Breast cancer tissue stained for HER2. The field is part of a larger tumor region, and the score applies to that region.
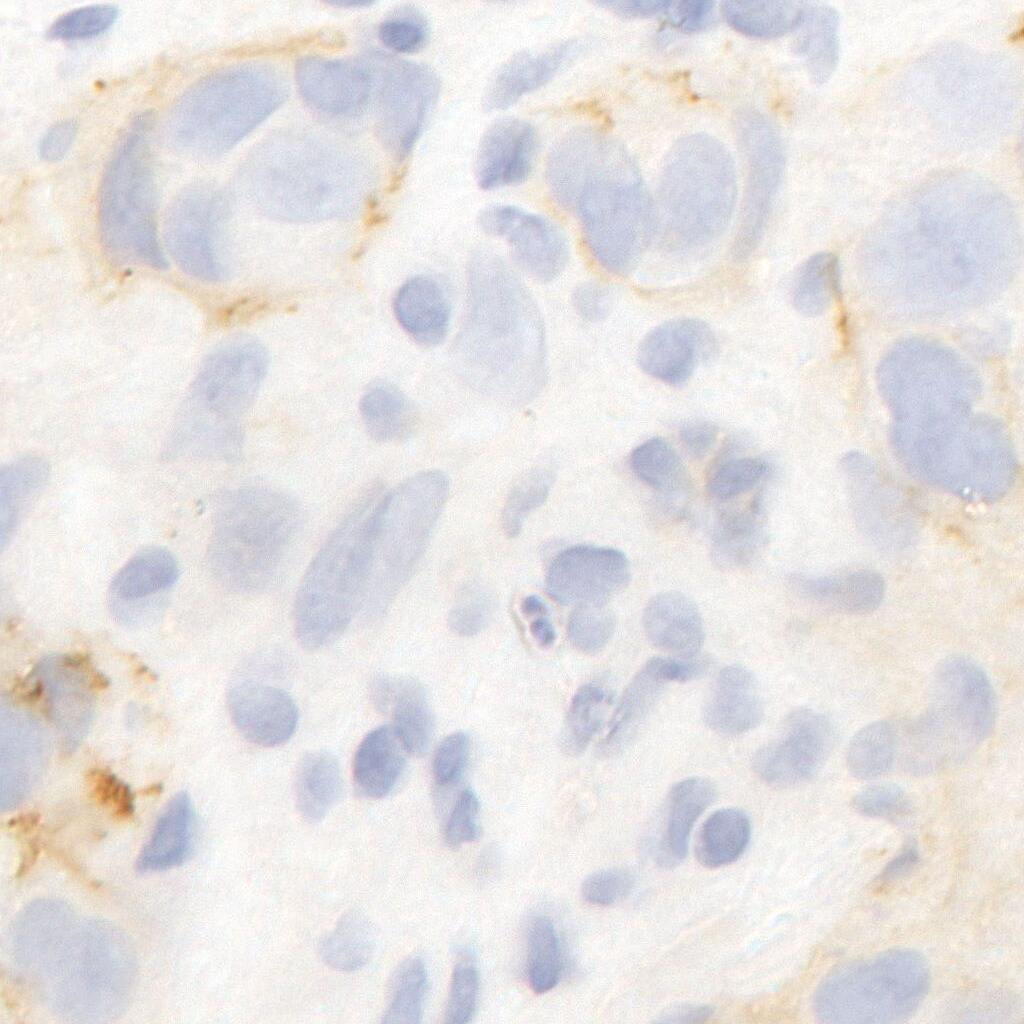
IHC score of the tumor region: 1+
Interpretation: negative